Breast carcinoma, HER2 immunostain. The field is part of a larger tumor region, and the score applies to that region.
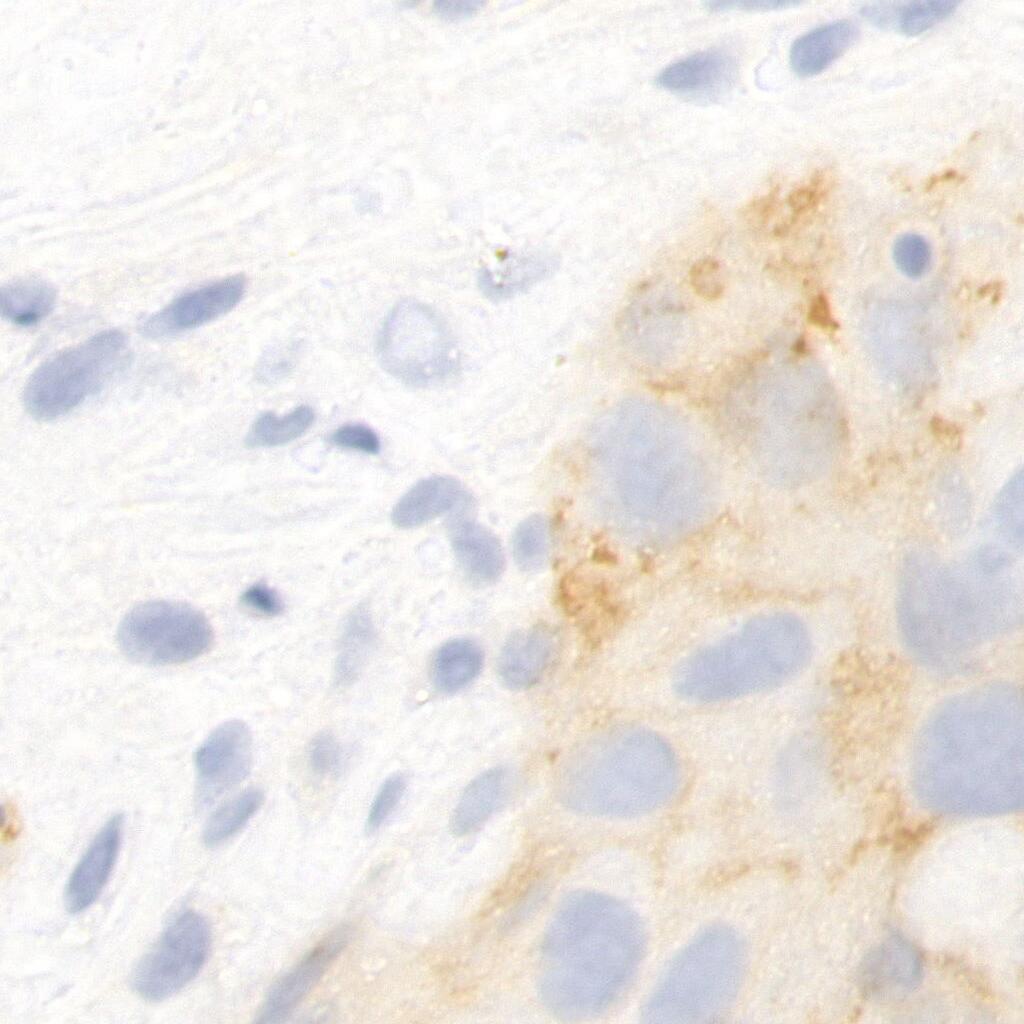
Region's HER2 IHC score: 1+
Interpretation: negative